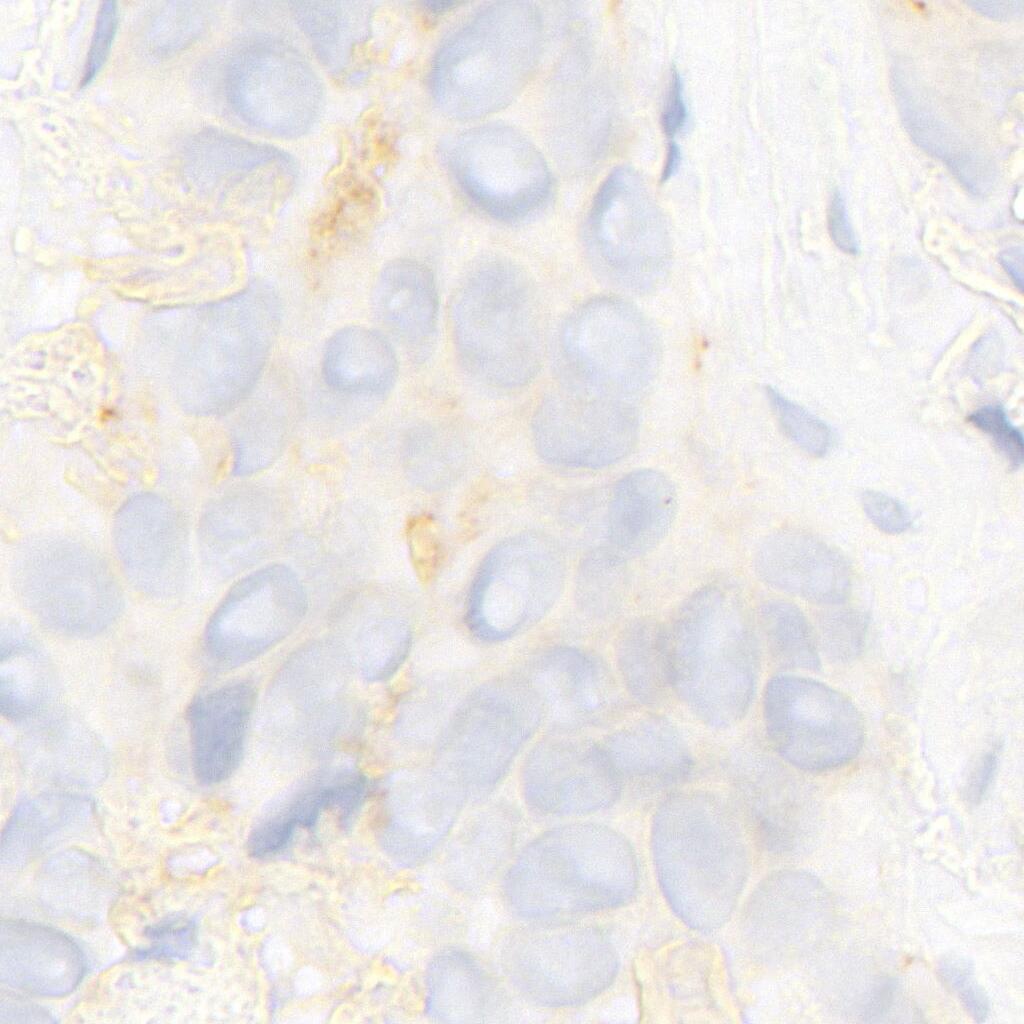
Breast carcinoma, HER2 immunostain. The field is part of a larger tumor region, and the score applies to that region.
IHC score of the tumor region: 0, negative.